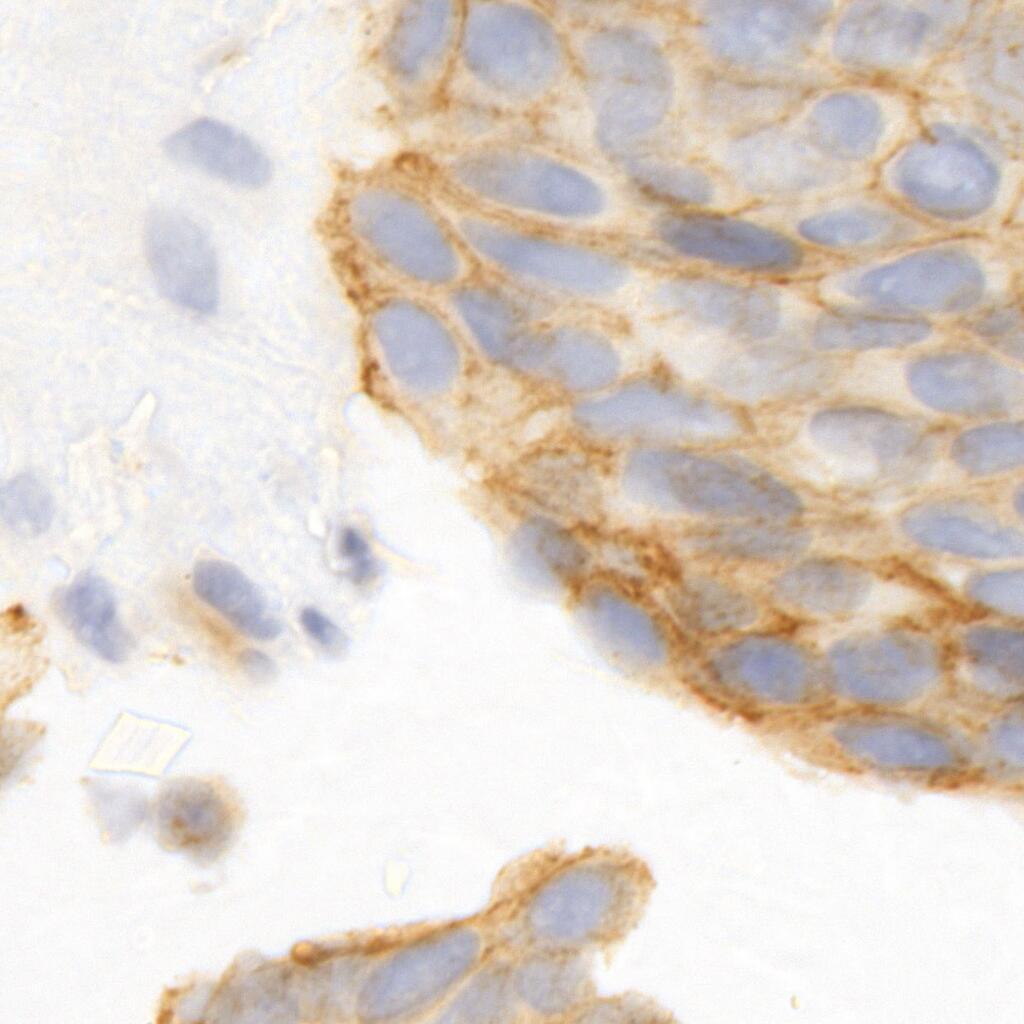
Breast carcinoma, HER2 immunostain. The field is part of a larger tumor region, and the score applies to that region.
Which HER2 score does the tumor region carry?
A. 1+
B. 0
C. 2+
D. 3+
A. 1+